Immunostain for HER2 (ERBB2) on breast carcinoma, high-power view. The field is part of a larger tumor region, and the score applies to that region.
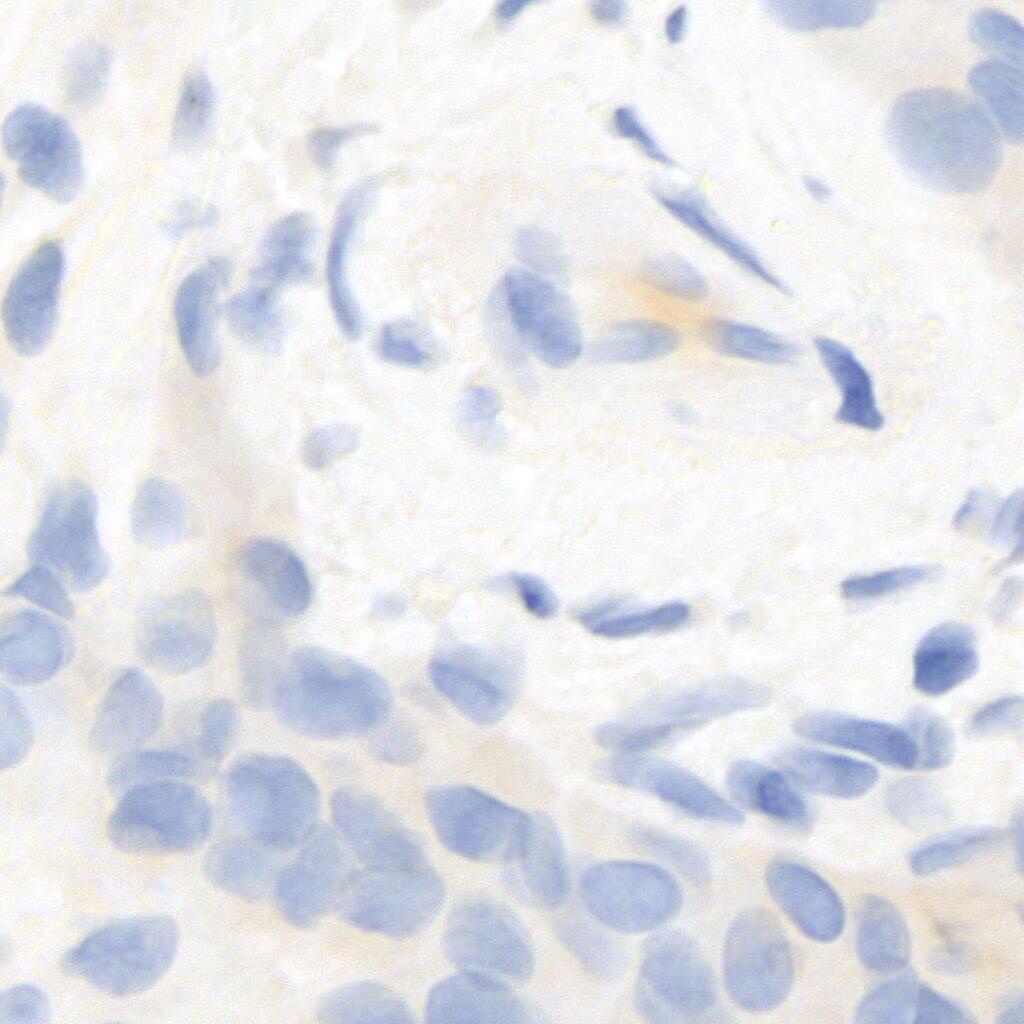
The region scores 0, which is negative.